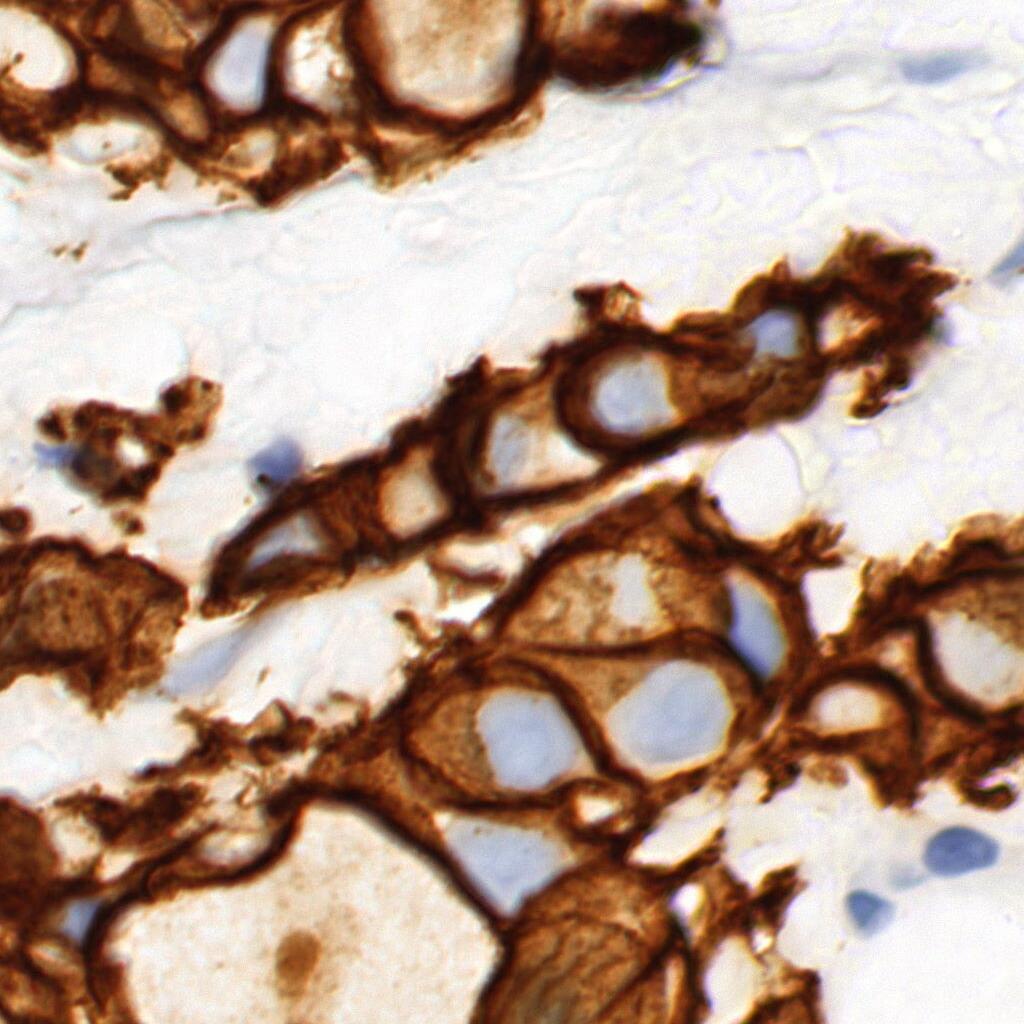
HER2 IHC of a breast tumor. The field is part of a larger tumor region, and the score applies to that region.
{"region_her2_ihc_score": "3+", "interpretation": "positive"}